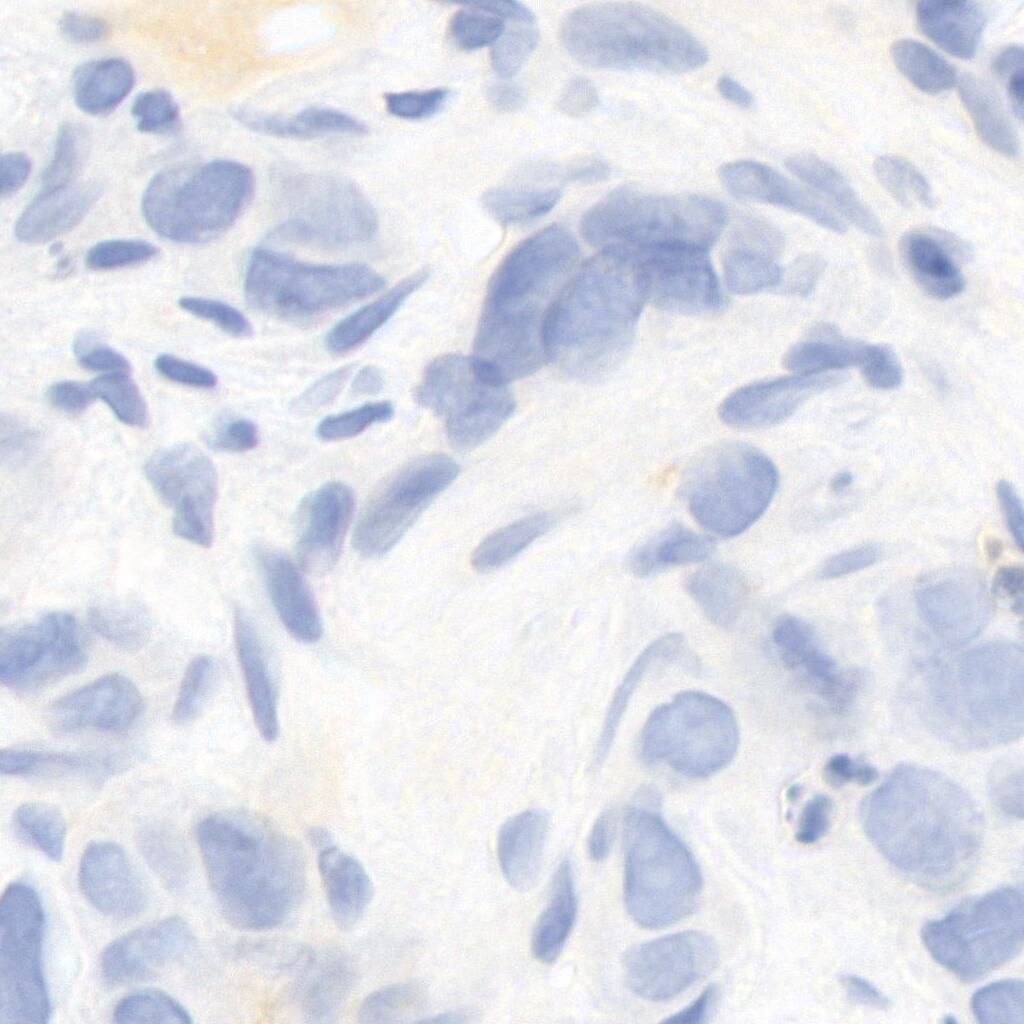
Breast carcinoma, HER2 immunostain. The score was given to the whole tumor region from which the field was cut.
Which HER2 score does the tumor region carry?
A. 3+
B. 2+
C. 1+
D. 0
D. 0